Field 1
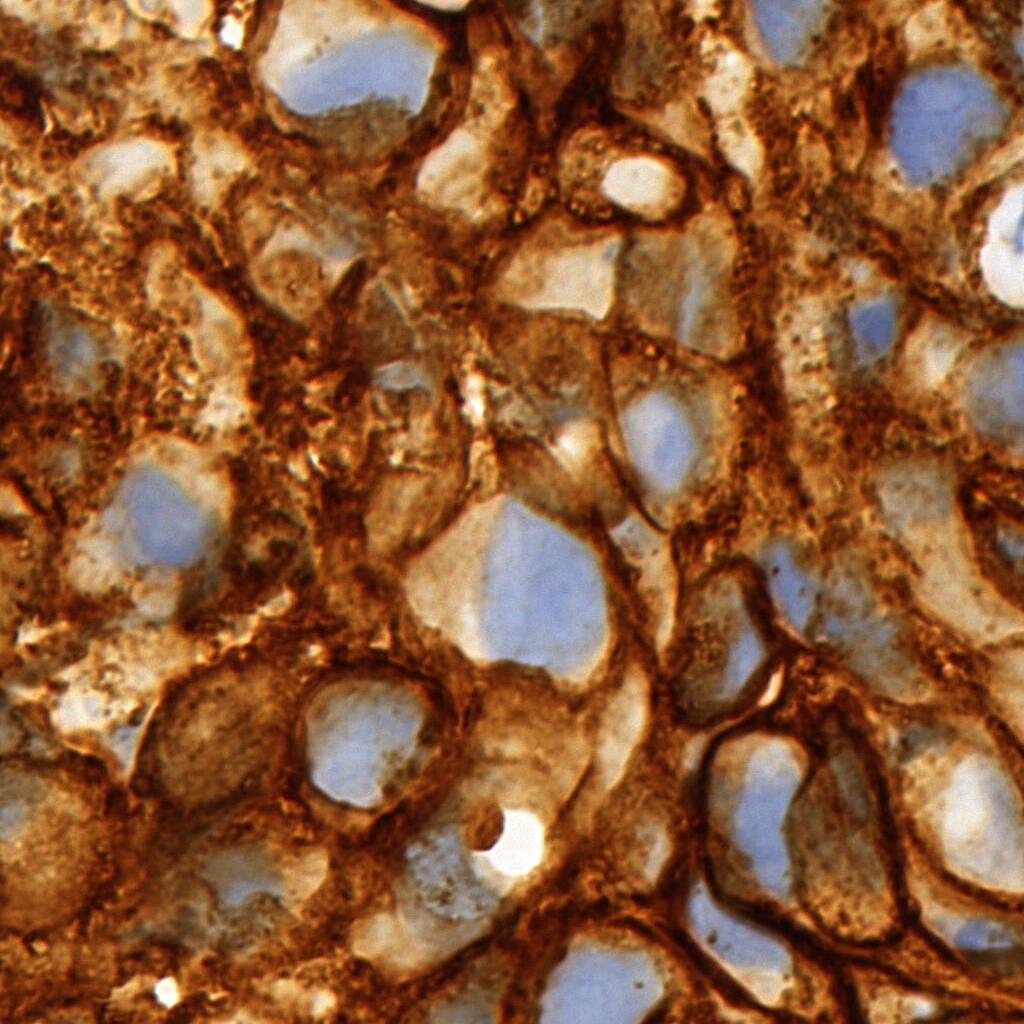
HER2 immunohistochemistry of breast cancer at high magnification.
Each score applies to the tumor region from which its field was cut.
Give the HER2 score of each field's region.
IHC score of the tumor region: 3+, positive. One field does not decide a patient's score, which is read over all tumor cells in the specimen.
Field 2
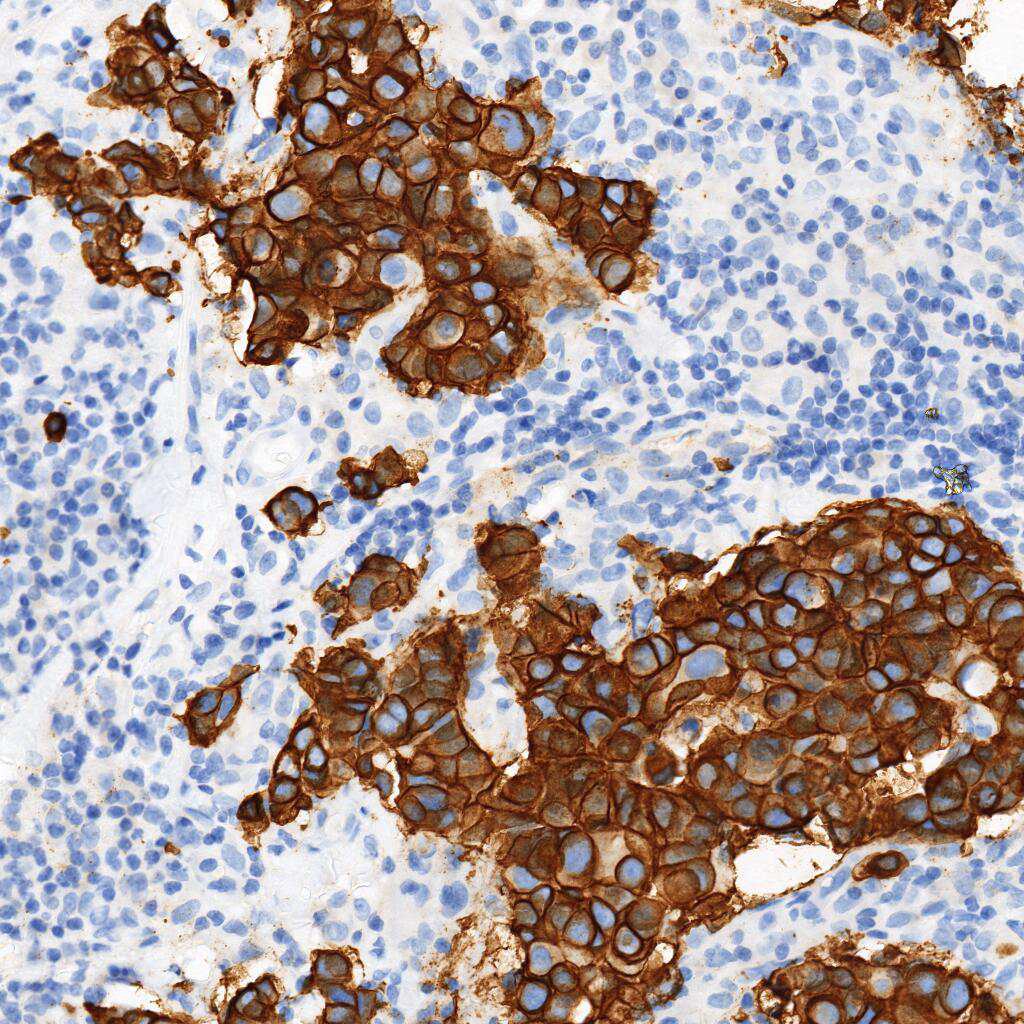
The region scores 3+, which is positive.
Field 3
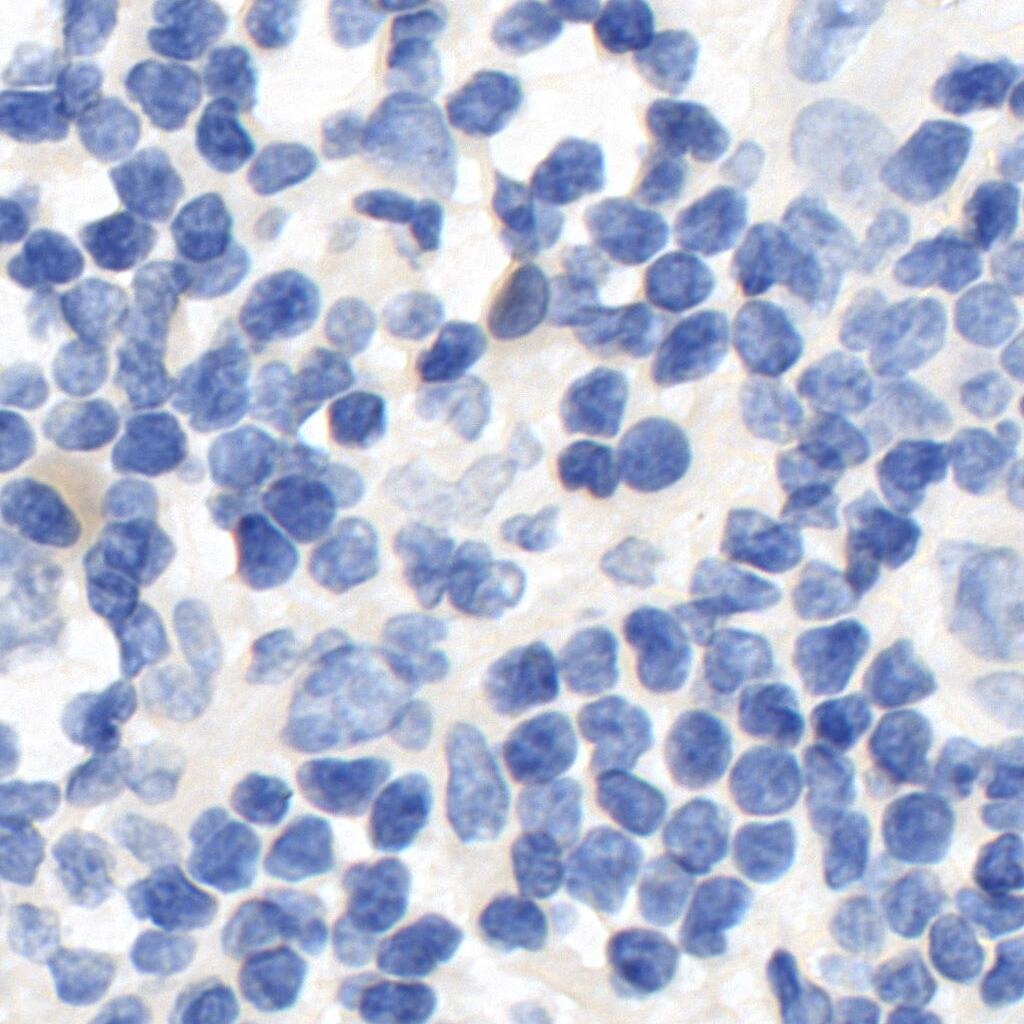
The region scores 0, which is negative.
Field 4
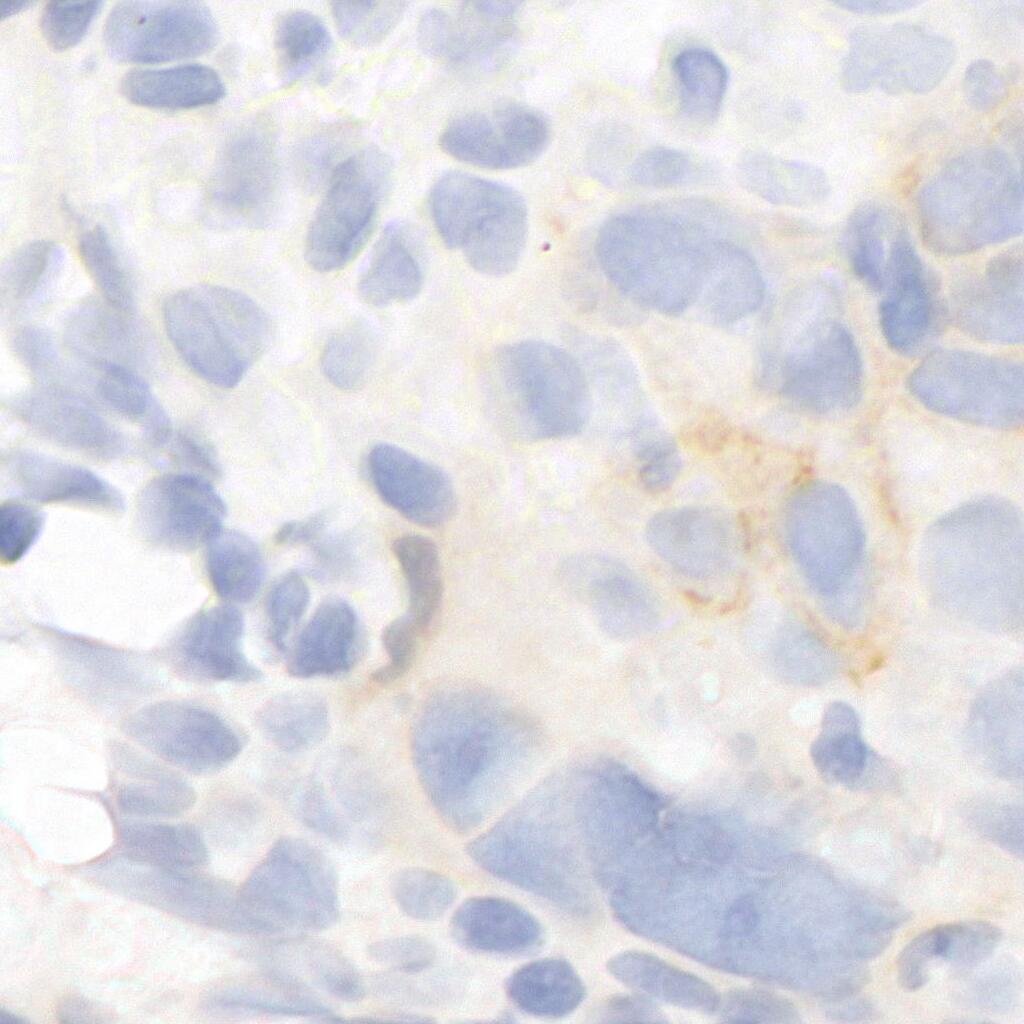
Region's HER2 IHC score: 0, negative.